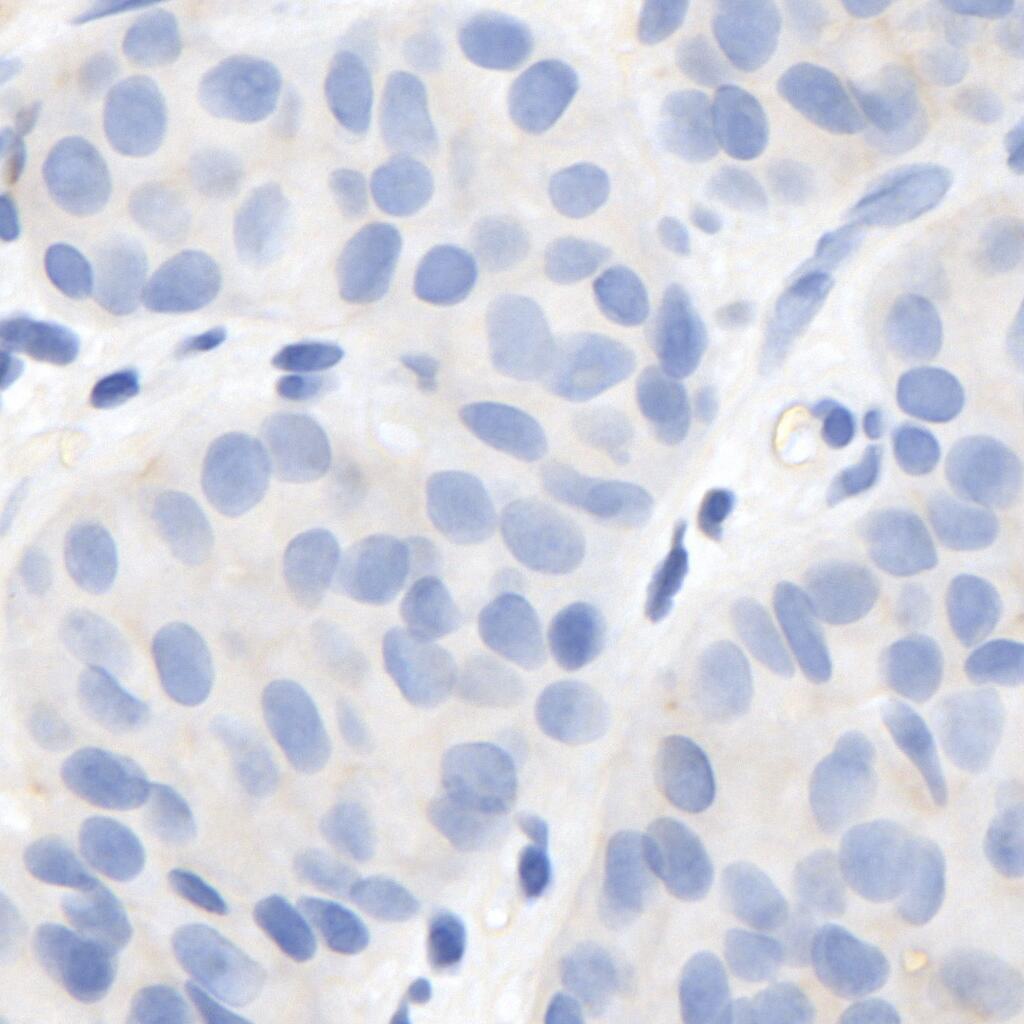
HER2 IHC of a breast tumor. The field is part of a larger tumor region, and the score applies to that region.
{"region_her2_ihc_score": "0", "interpretation": "negative"}